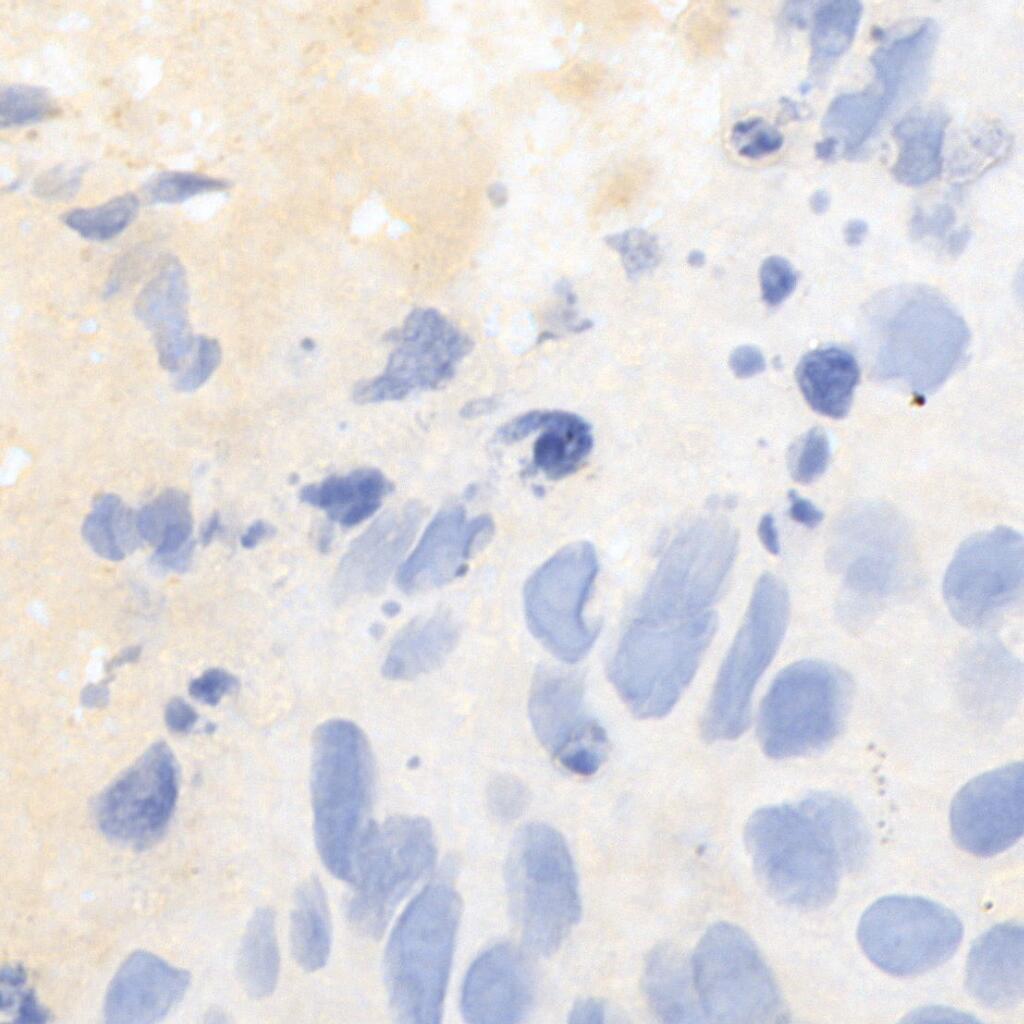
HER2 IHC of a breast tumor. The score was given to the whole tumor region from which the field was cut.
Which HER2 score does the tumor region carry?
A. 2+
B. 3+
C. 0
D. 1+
C. 0